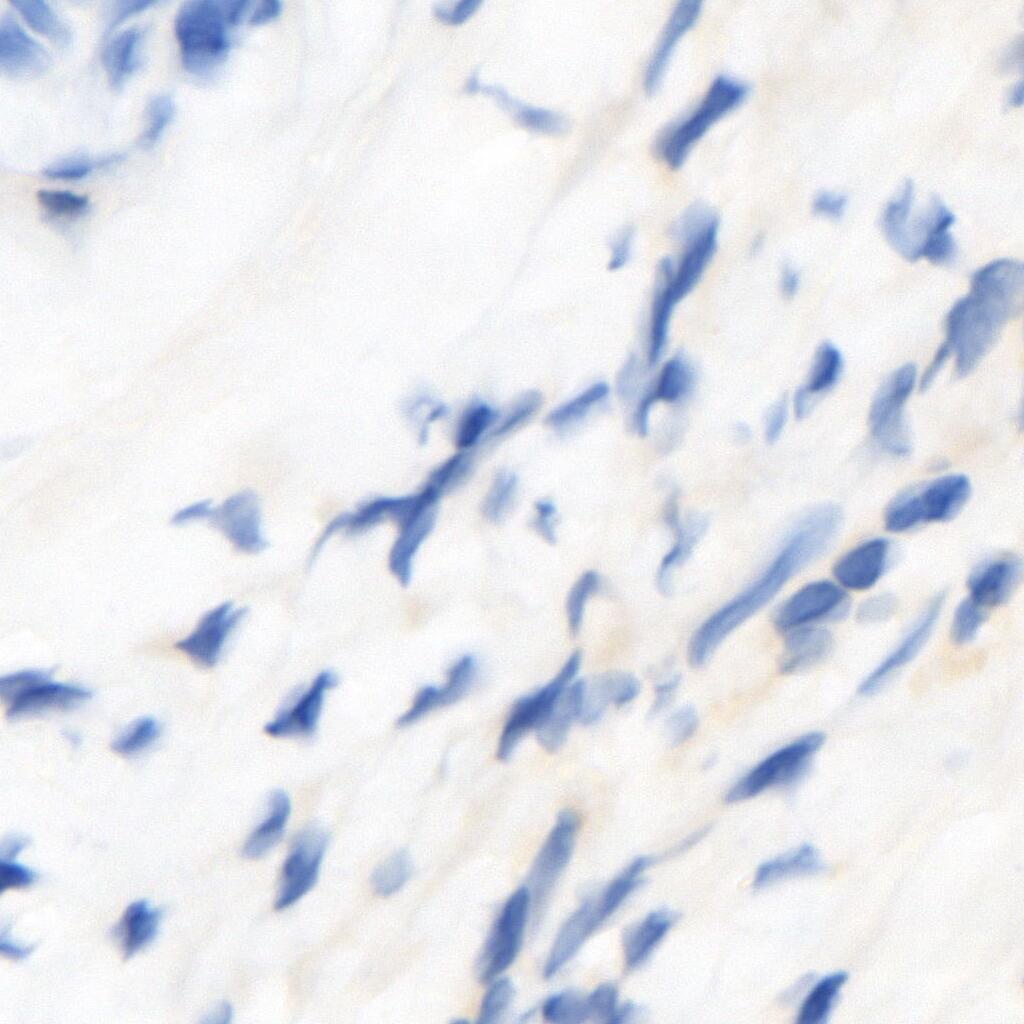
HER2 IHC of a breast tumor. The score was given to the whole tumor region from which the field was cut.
HER2 score of the region: 0
Interpretation: negative